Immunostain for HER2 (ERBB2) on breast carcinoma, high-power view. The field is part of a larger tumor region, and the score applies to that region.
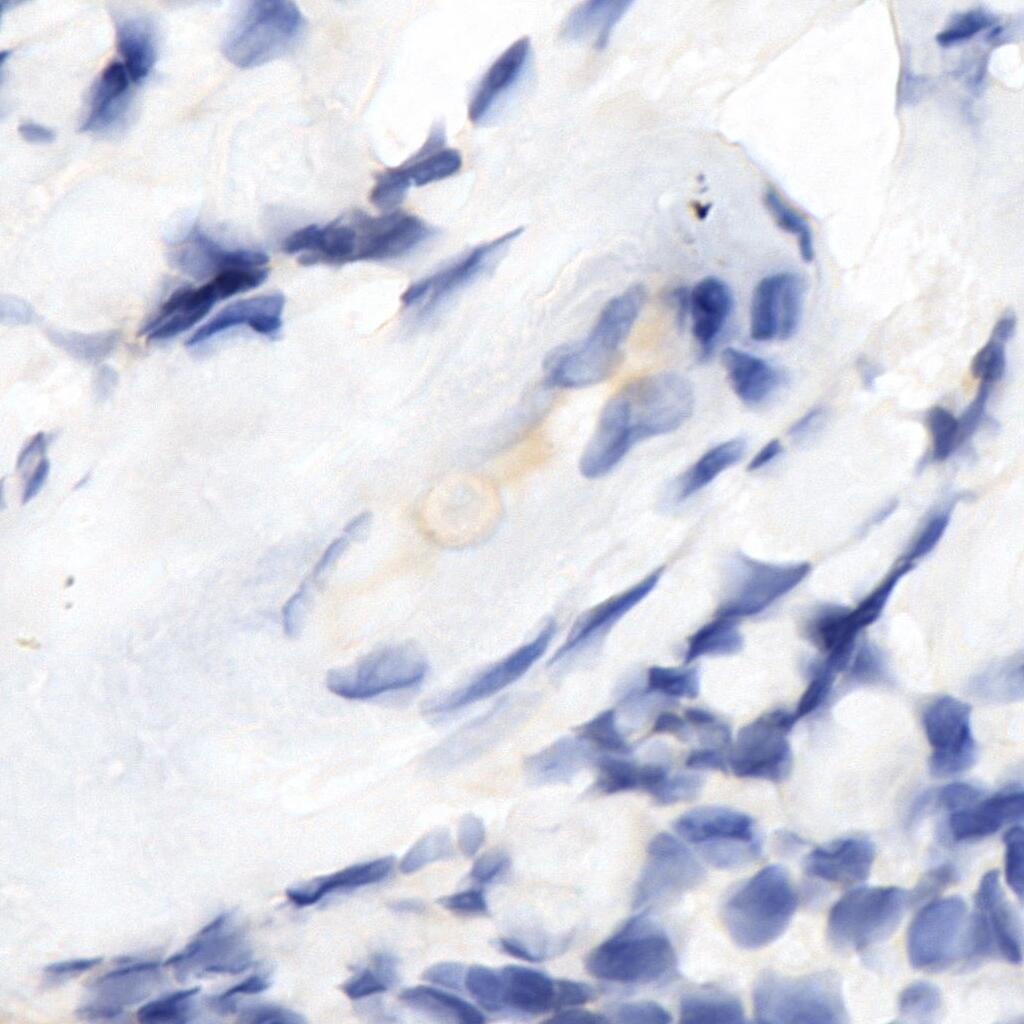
HER2 score of the region: 0, negative. One field does not decide a patient's score, which is read over all tumor cells in the specimen.